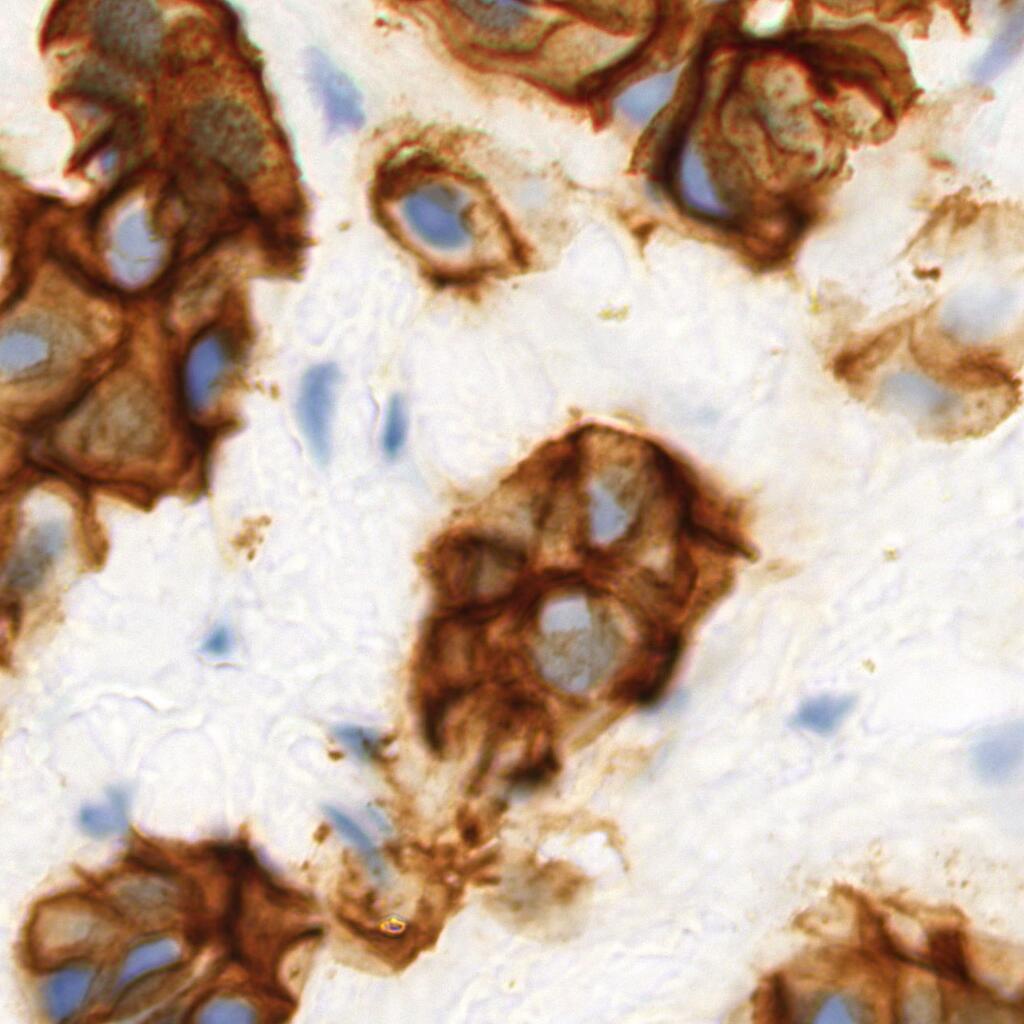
HER2 immunohistochemistry of breast cancer at high magnification.
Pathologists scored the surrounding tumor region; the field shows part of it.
Region's HER2 IHC score: 3+
Interpretation: positive